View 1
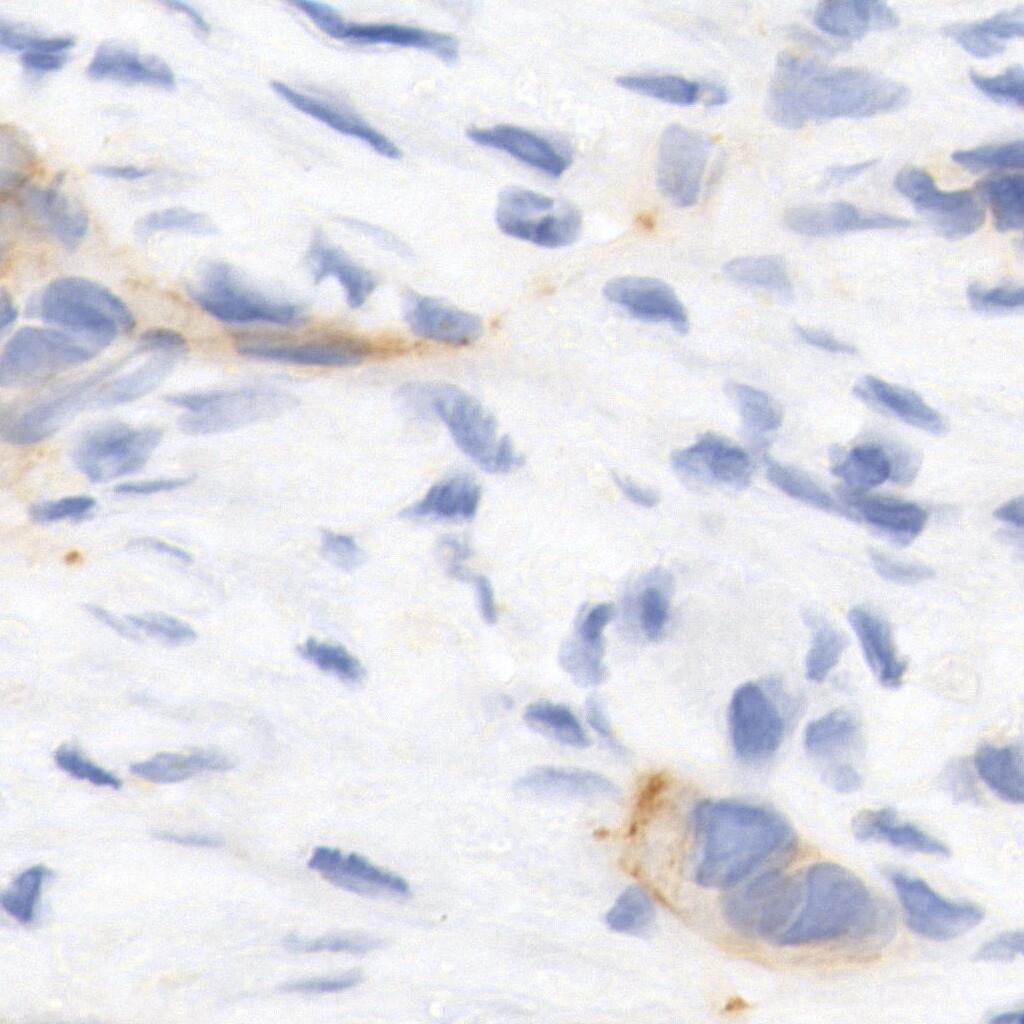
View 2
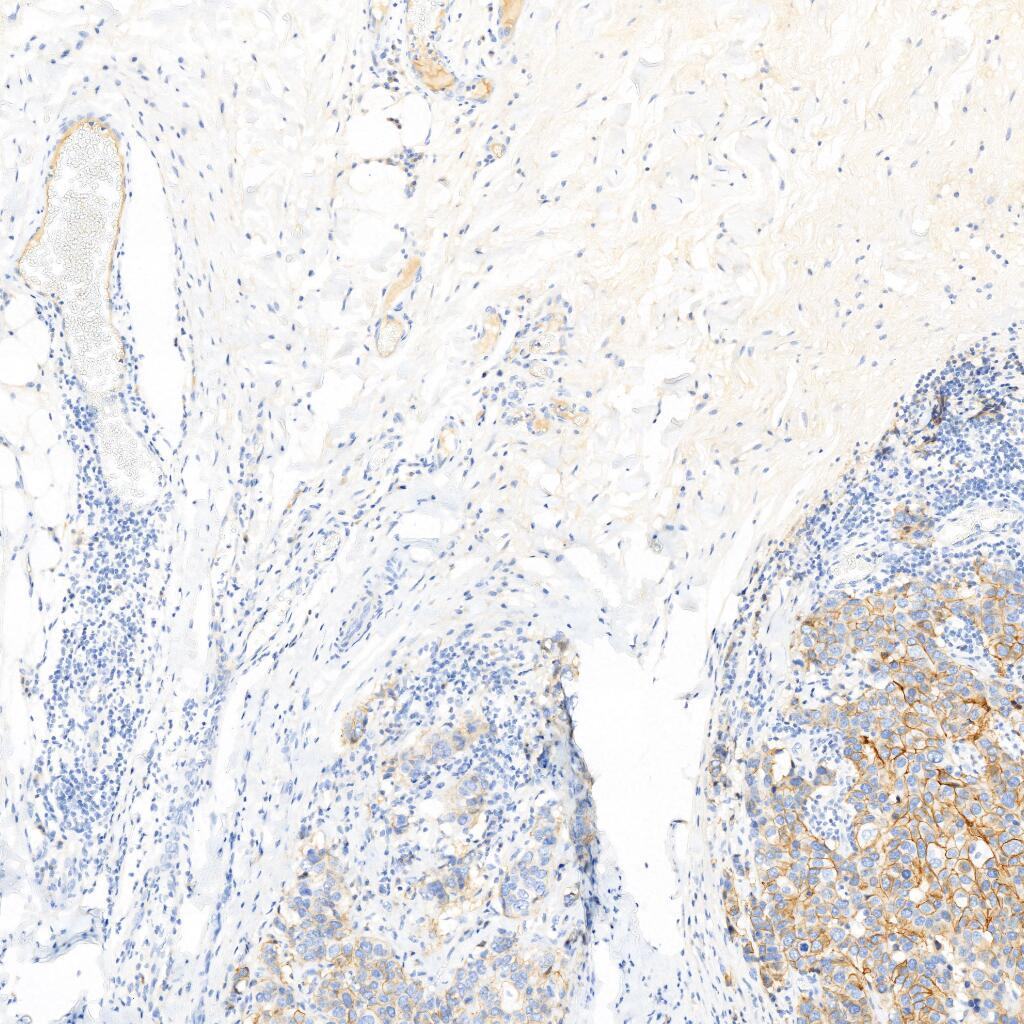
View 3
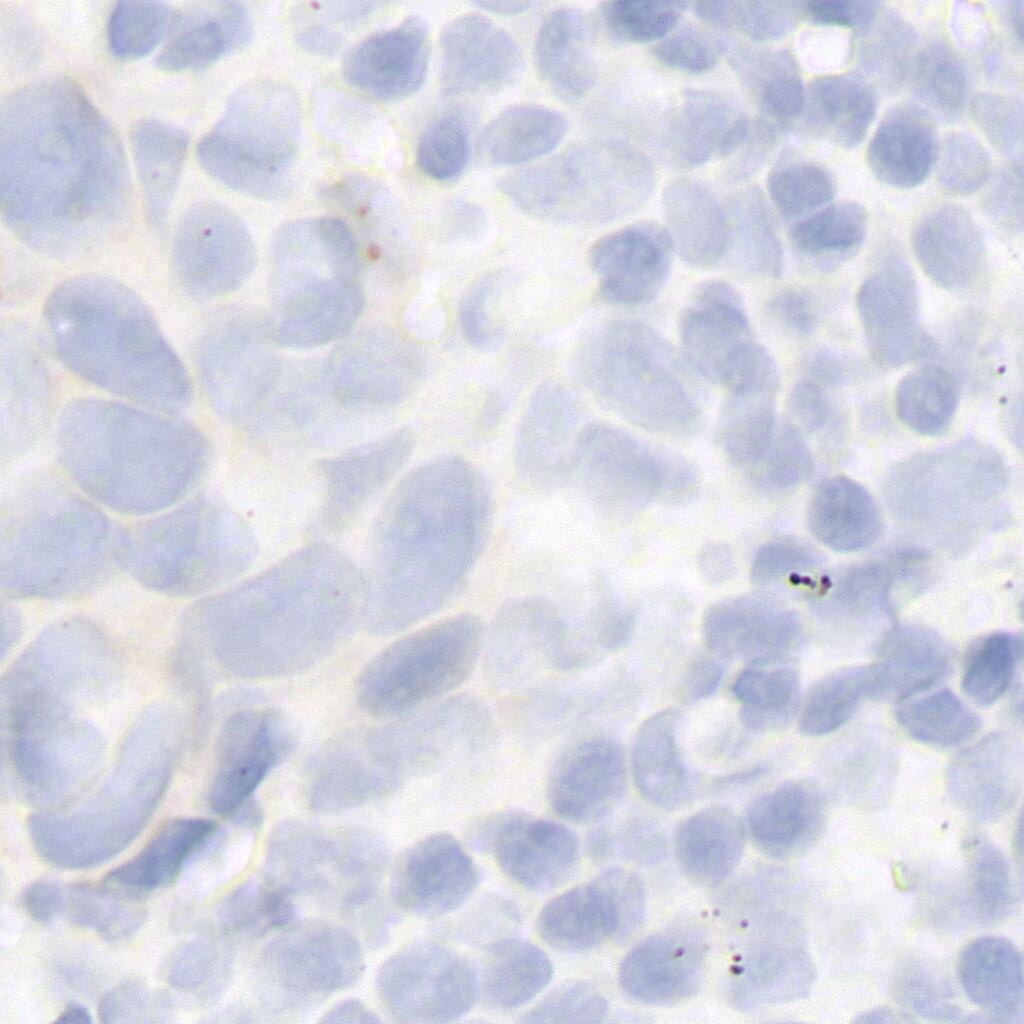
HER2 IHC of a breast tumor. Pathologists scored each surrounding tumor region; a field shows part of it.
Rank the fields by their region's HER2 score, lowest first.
View 3 (0), View 1 (1+), View 2 (2+).
View 1: negative.
View 2: equivocal.
View 3: negative.